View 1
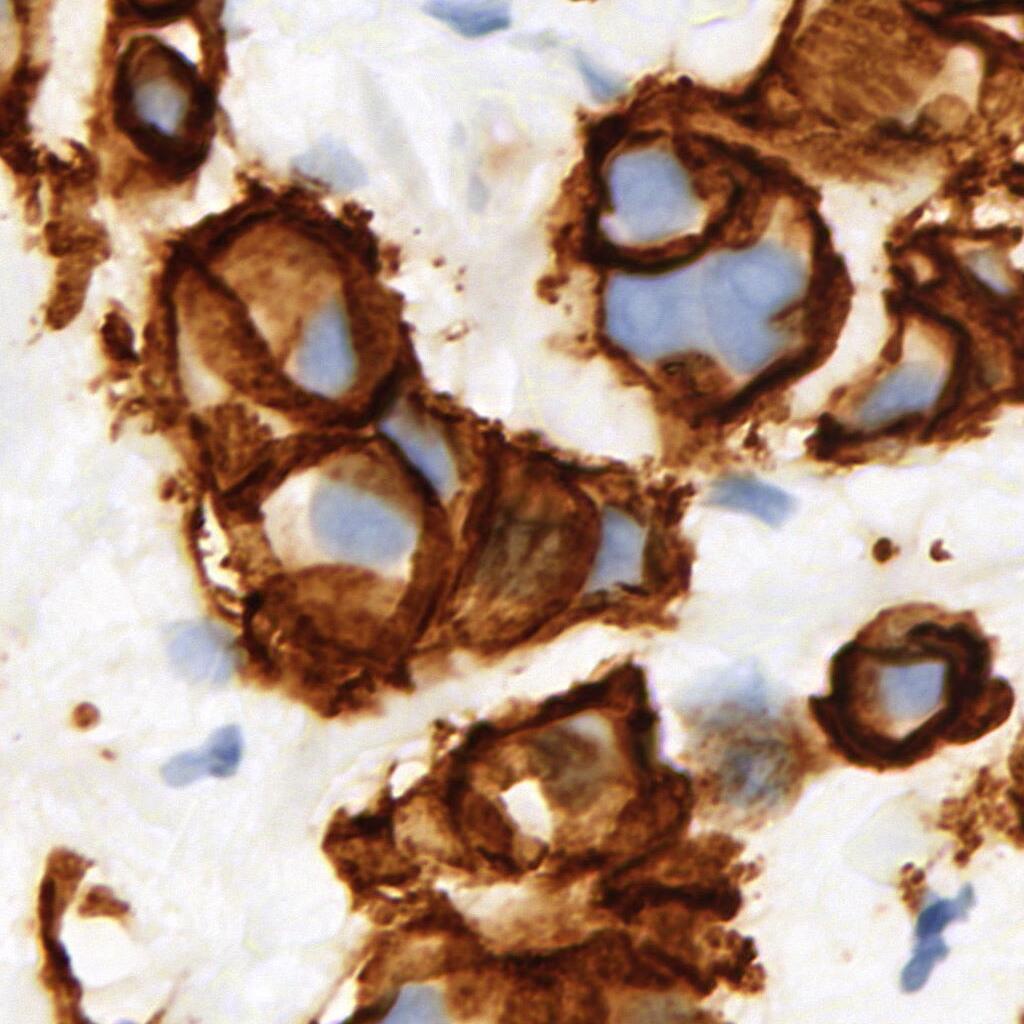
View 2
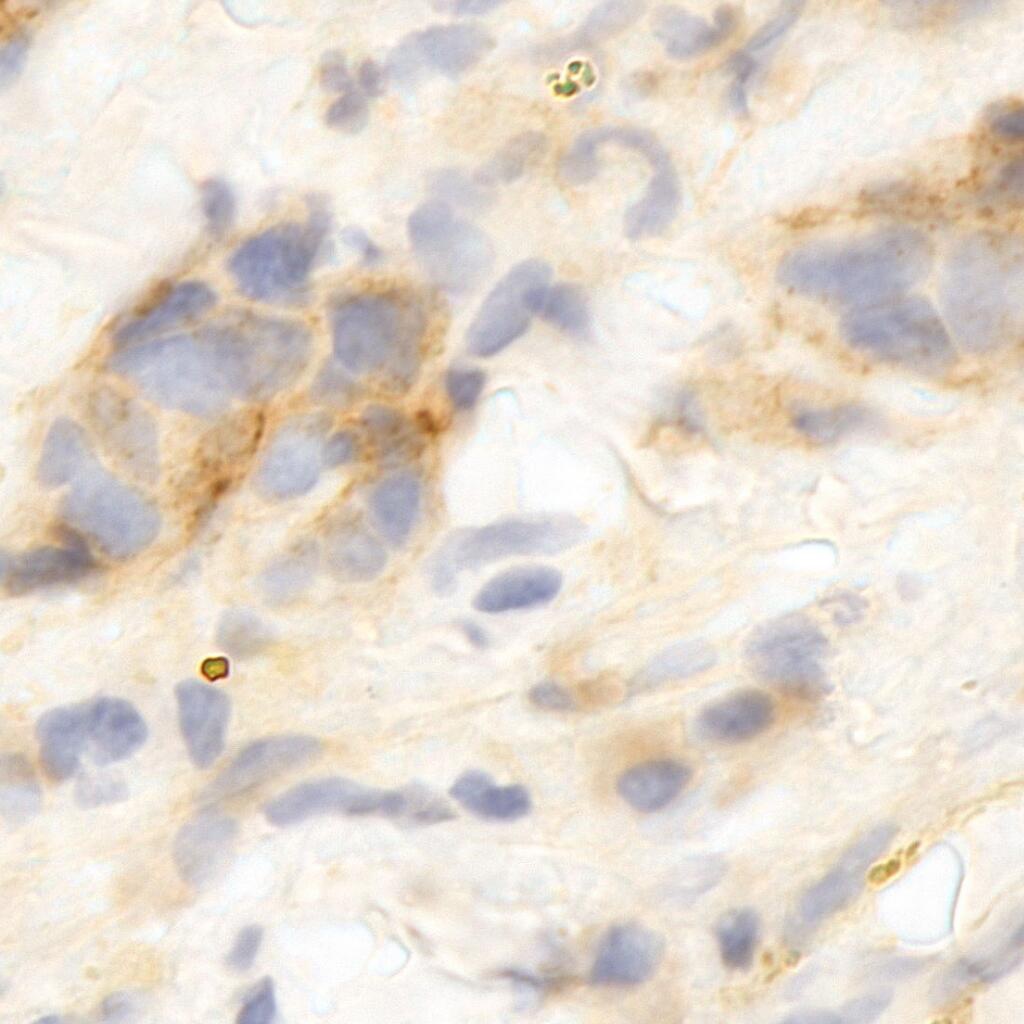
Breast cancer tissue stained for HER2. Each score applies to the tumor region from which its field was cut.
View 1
{"region_her2_score": "3+", "interpretation": "positive"}
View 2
{"region_her2_ihc_score": "1+", "interpretation": "negative"}